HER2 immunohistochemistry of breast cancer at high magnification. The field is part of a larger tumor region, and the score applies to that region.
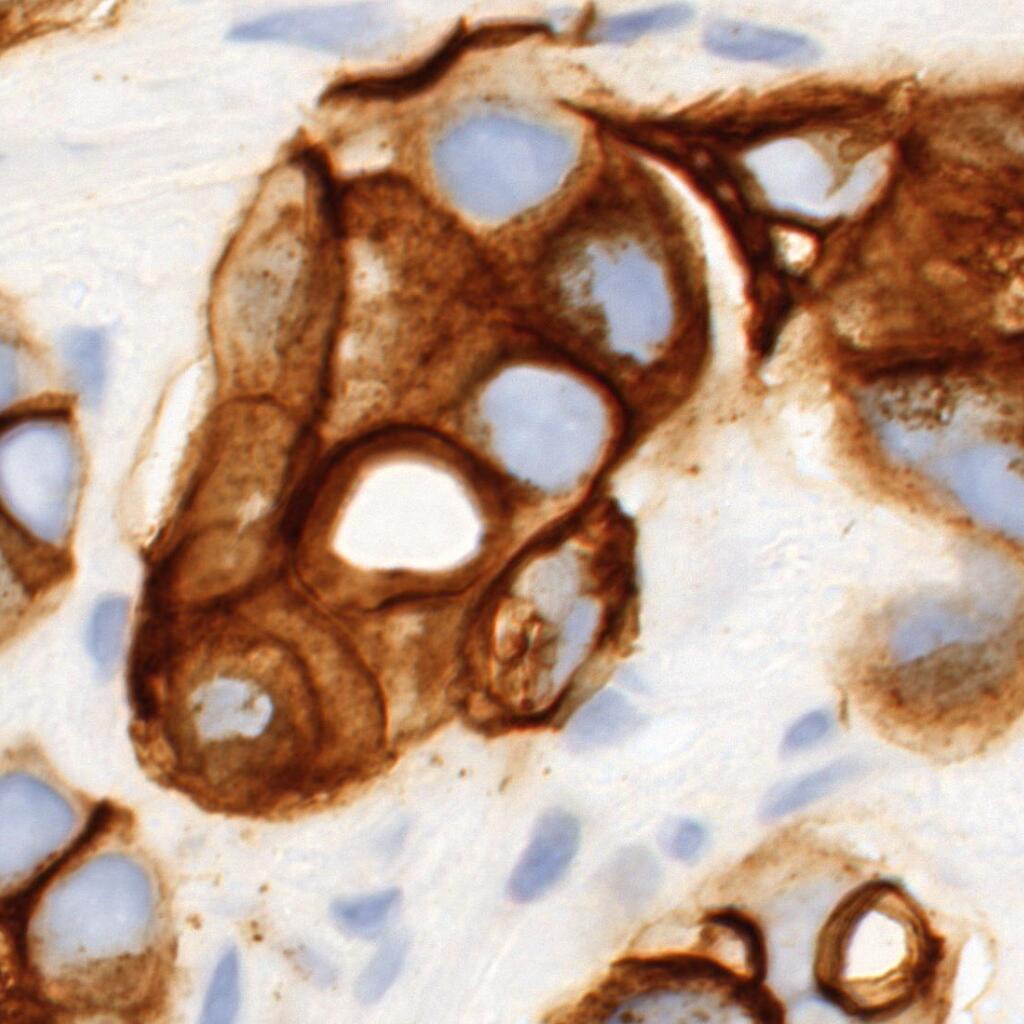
The region scores 3+, which is positive.